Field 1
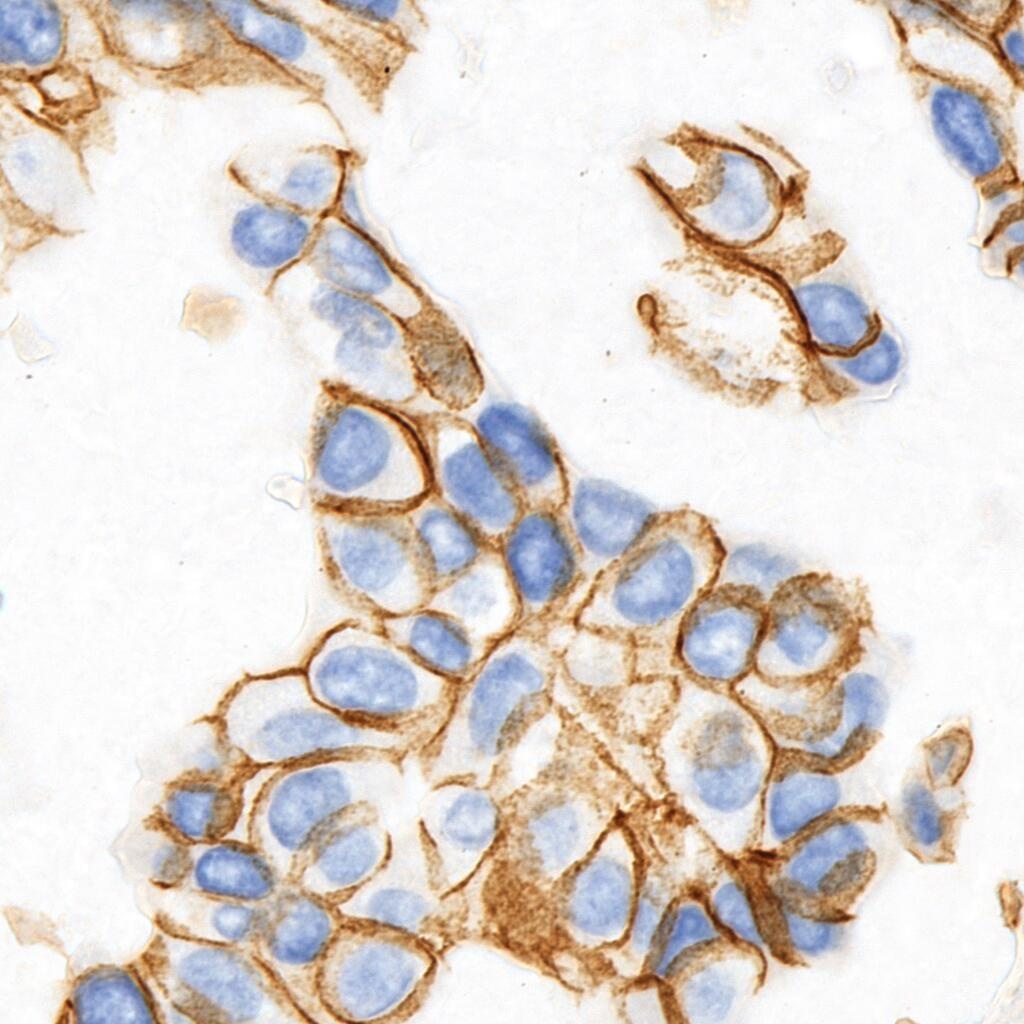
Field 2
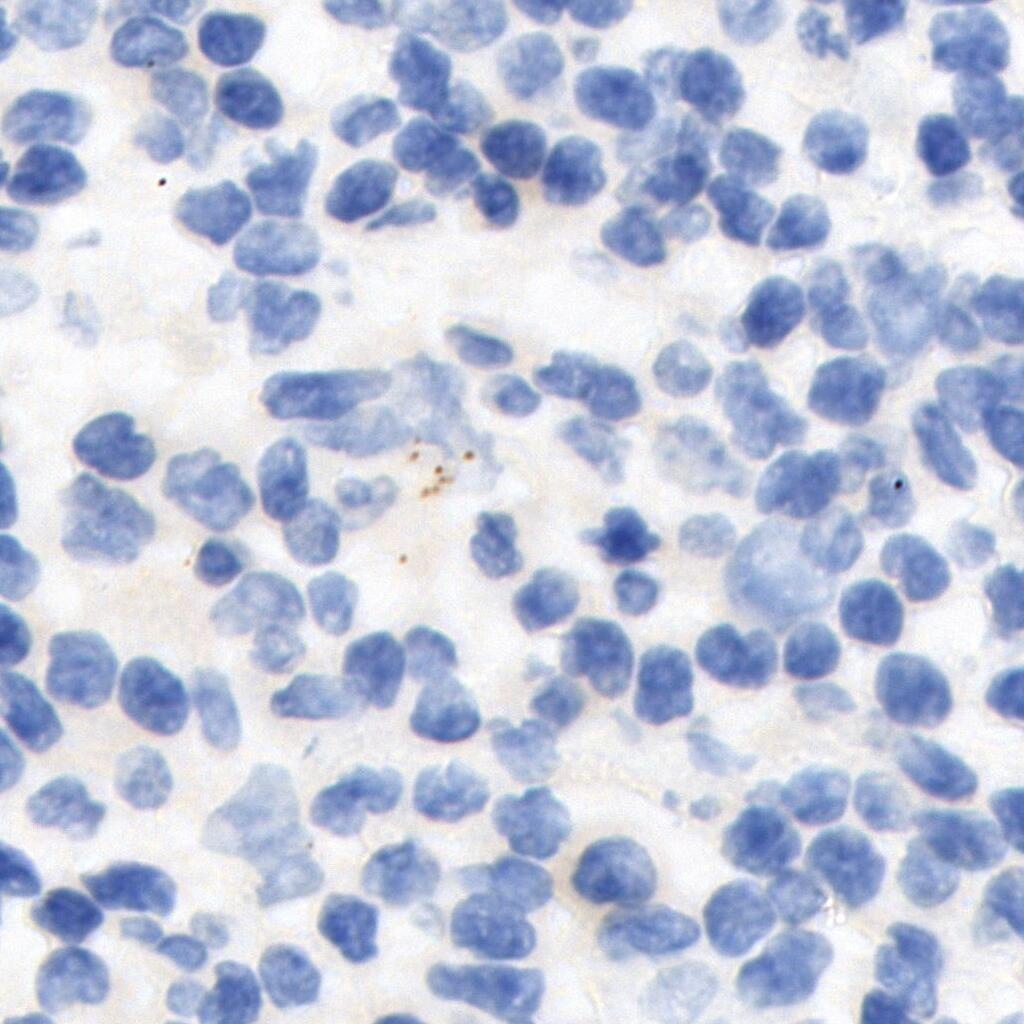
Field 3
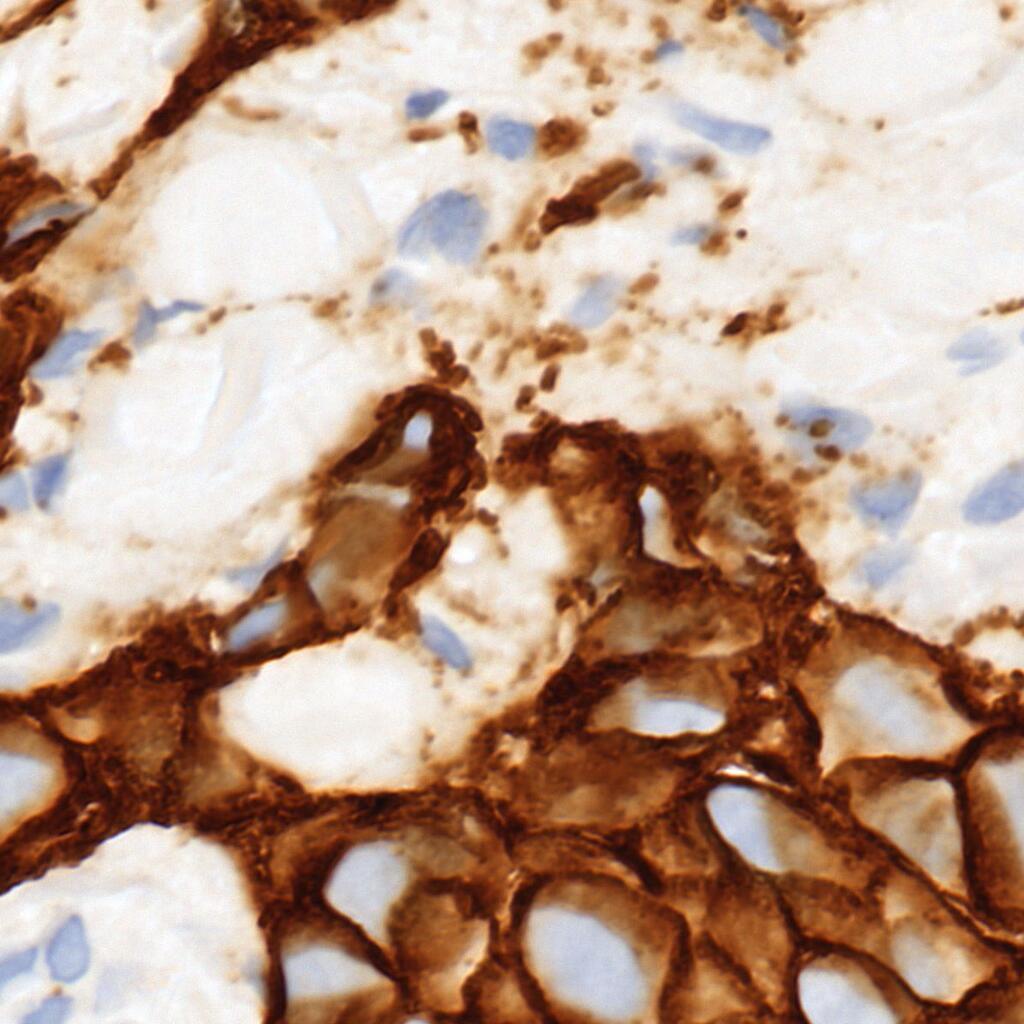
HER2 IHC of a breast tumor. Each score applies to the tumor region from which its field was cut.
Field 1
Region's HER2 IHC score: 2+
Interpretation: equivocal
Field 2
Region's HER2 IHC score: 0
Interpretation: negative
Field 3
HER2 score of the region: 3+
Interpretation: positive